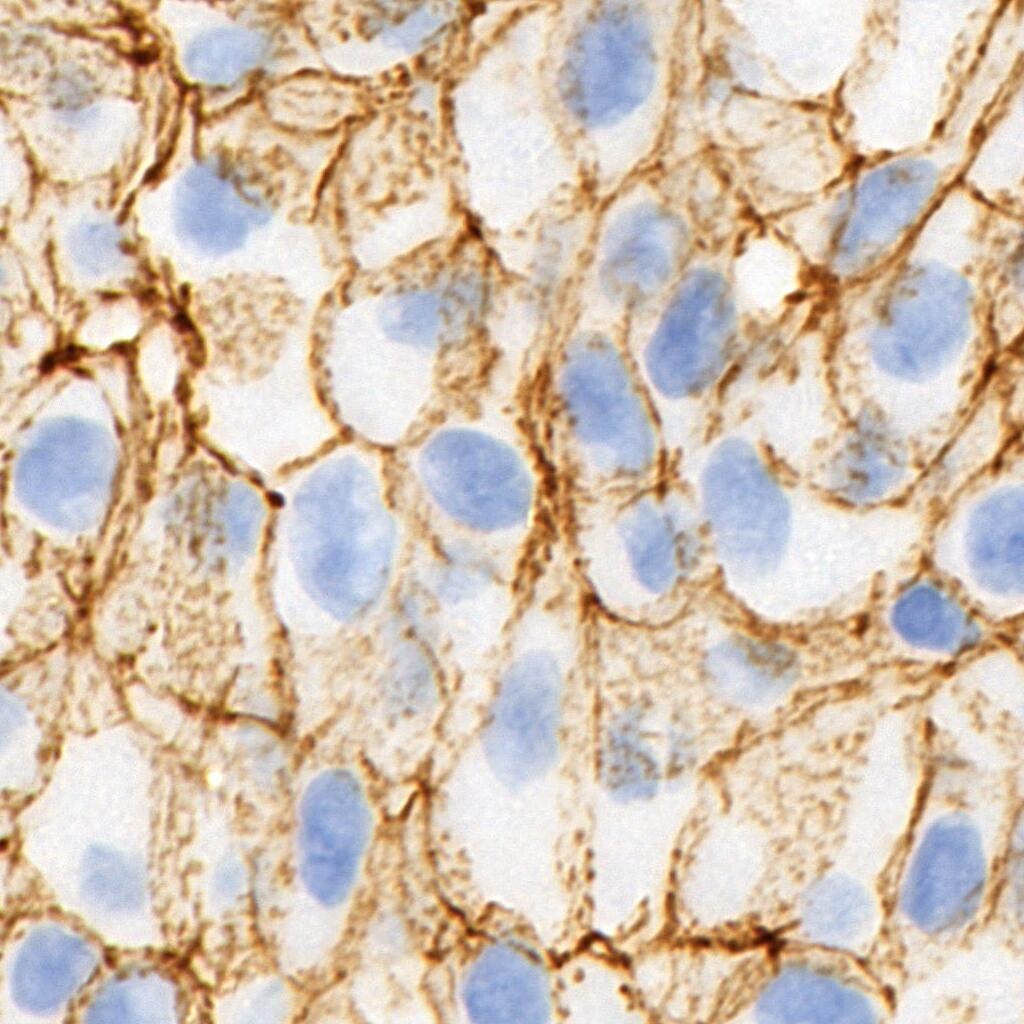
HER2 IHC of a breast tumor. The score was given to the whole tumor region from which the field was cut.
The region is equivocal for HER2 by immunohistochemistry (score 2+). A patient's HER2 score is read over the whole tumor, not one field.